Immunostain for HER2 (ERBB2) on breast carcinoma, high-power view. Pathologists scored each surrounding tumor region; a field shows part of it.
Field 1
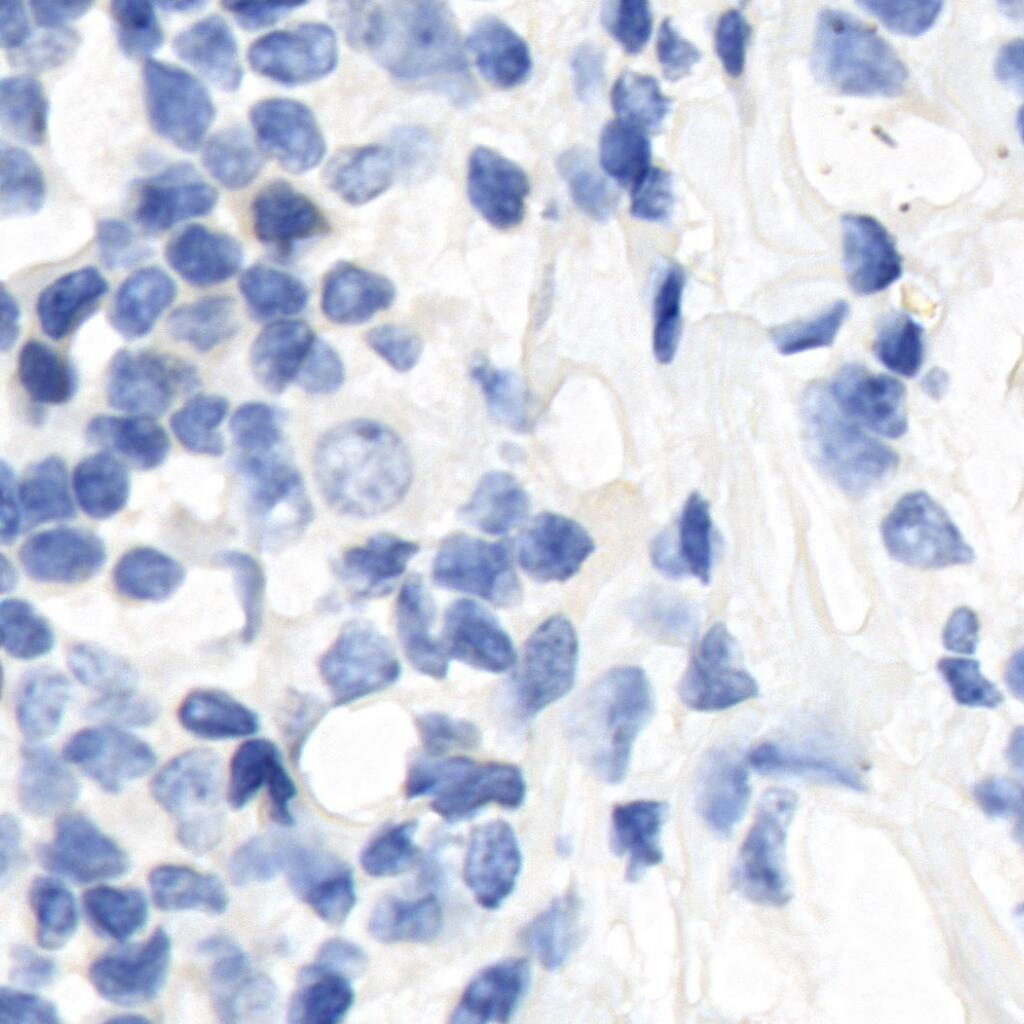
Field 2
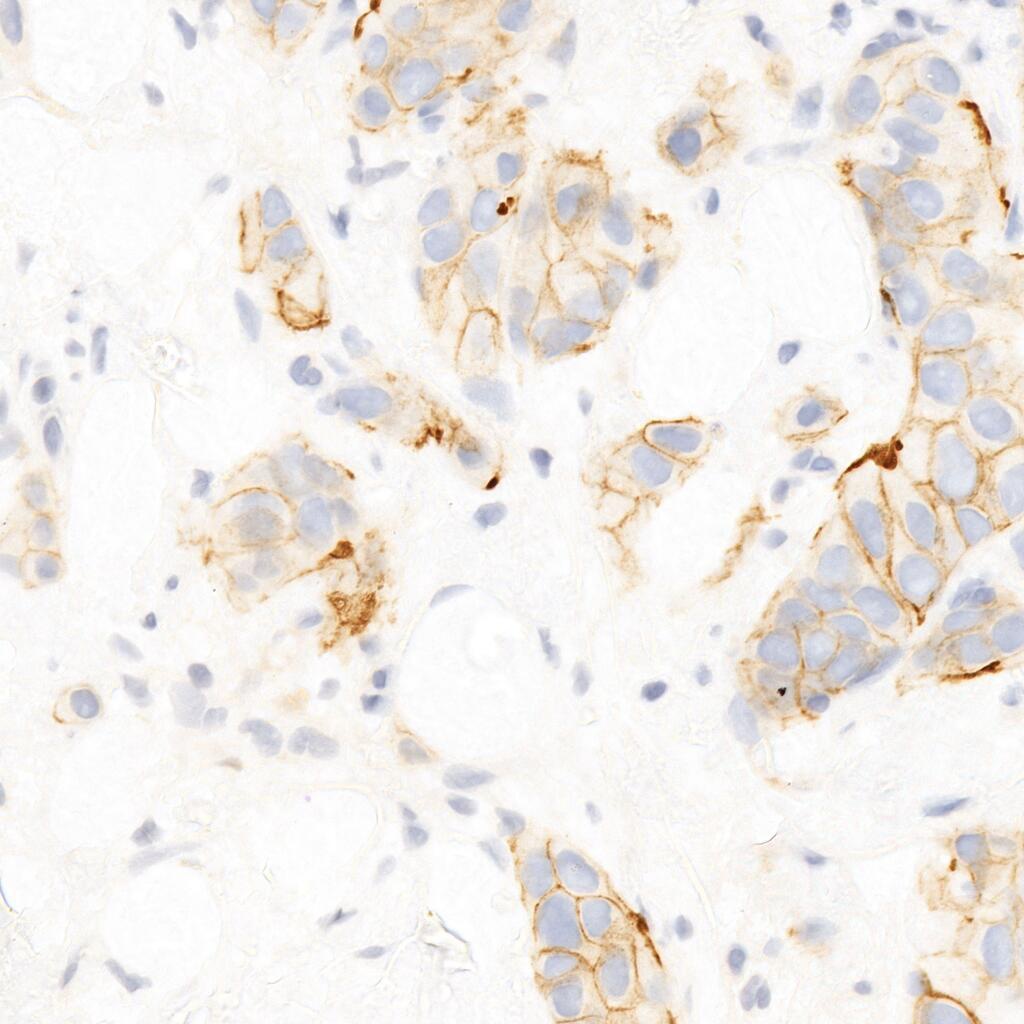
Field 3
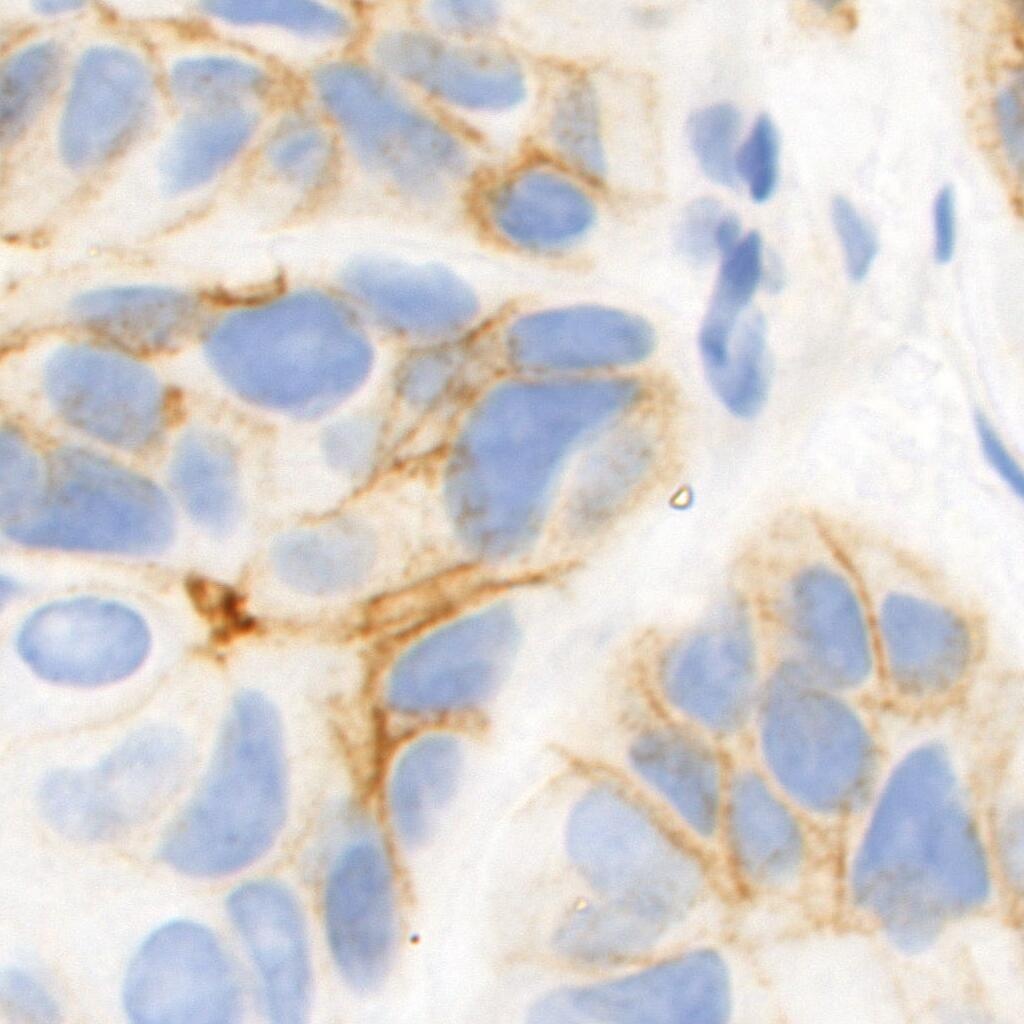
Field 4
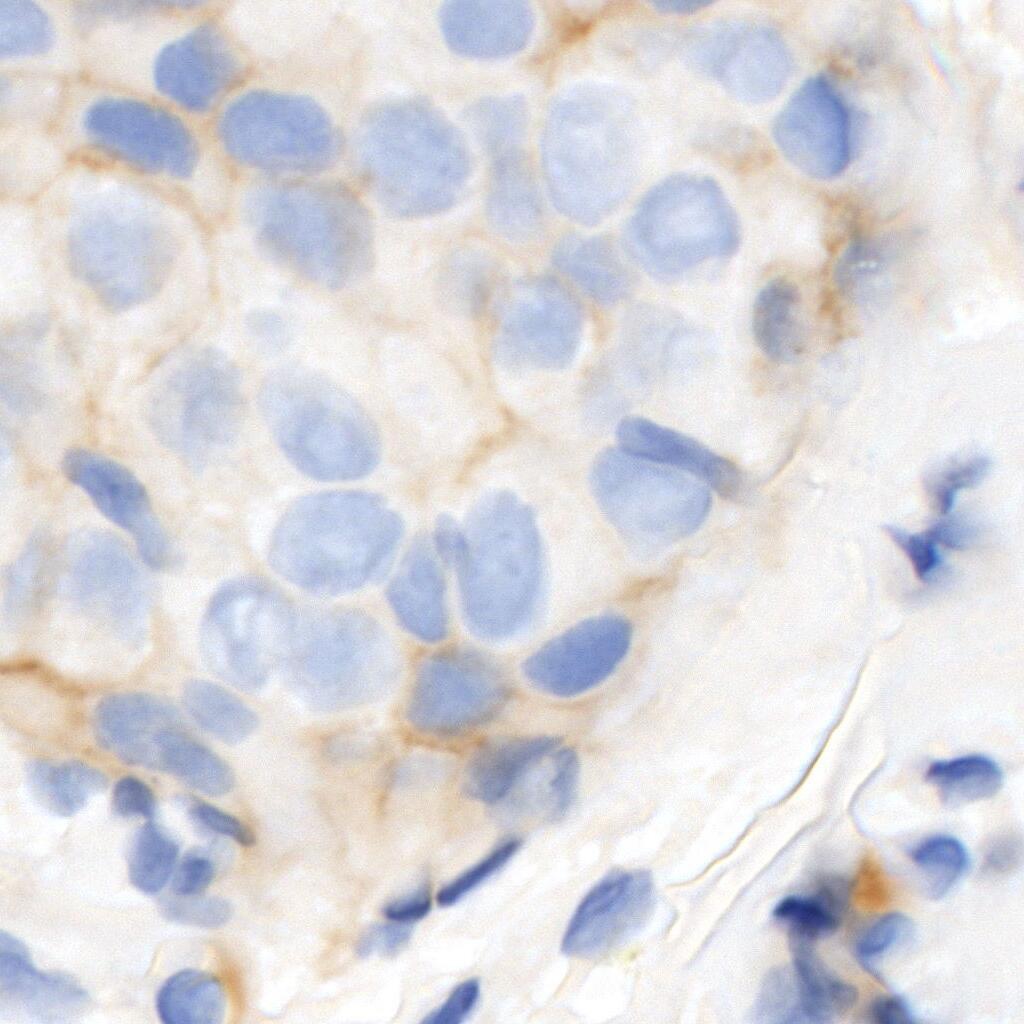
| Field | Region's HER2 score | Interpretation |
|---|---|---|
| 1 | 0 | negative |
| 2 | 1+ | negative |
| 3 | 2+ | equivocal |
| 4 | 1+ | negative |